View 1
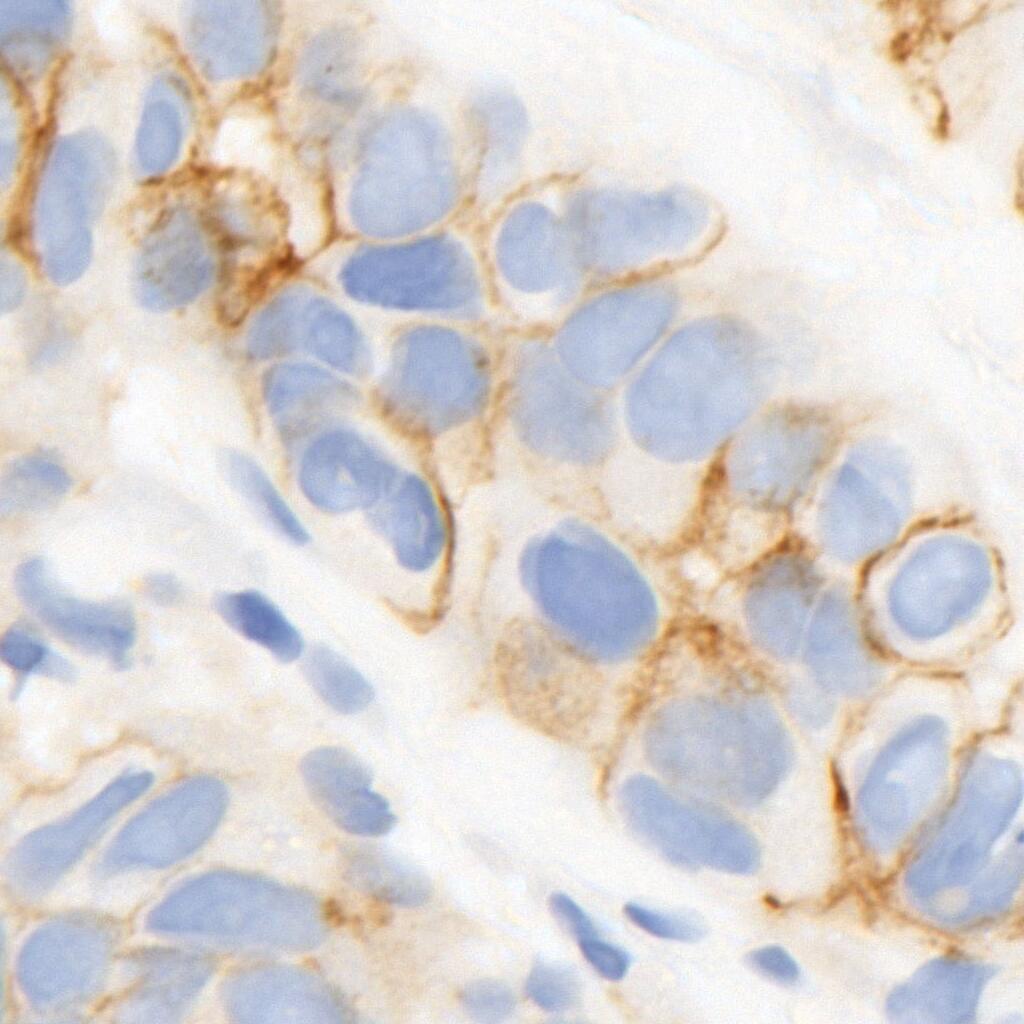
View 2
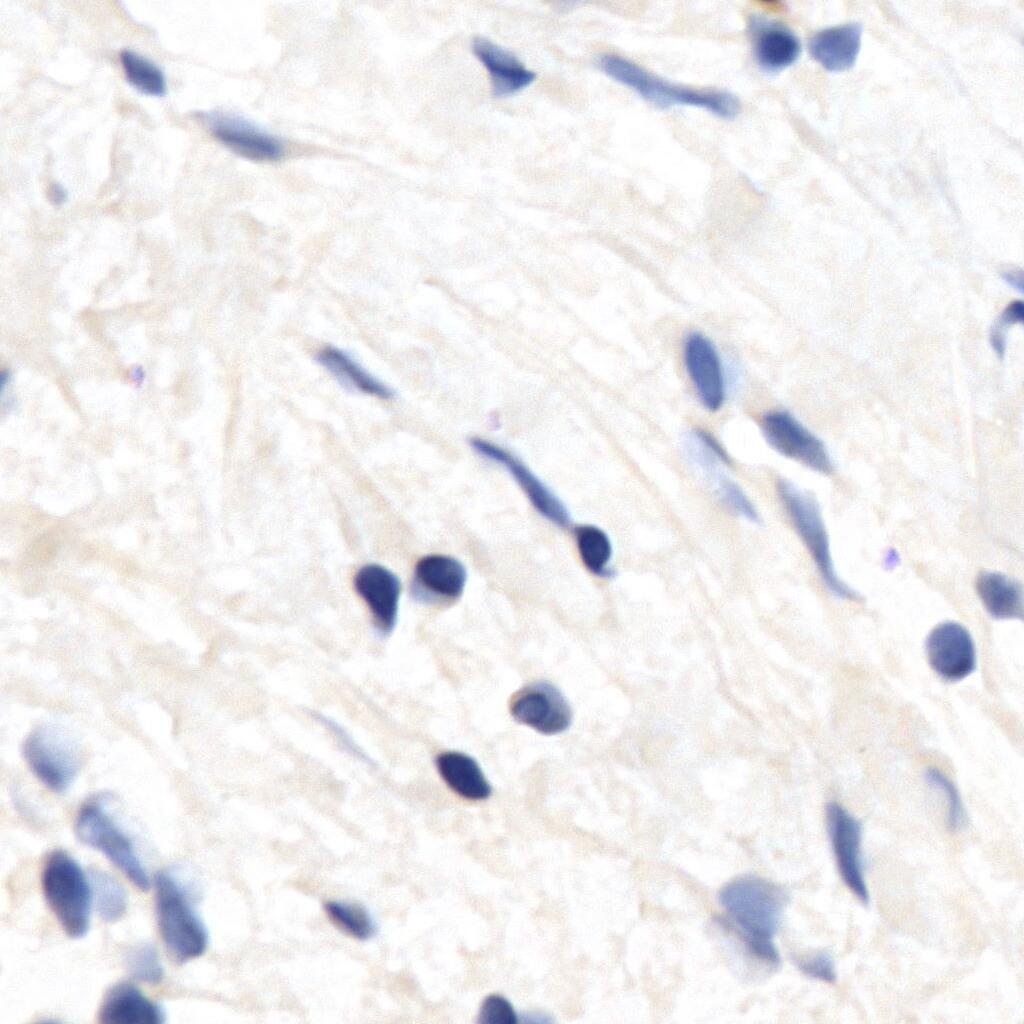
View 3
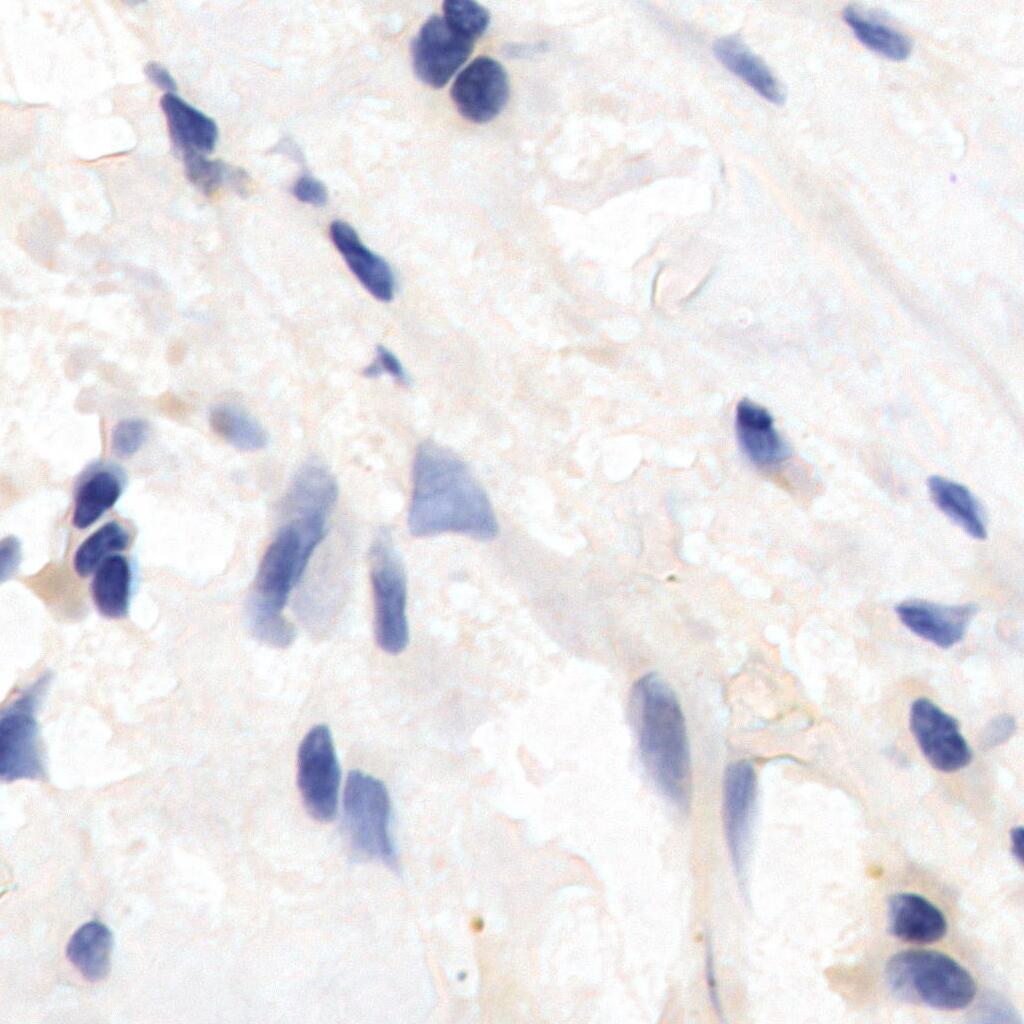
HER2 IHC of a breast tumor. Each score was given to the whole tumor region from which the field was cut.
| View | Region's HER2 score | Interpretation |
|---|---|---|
| 1 | 1+ | negative |
| 2 | 0 | negative |
| 3 | 0 | negative |